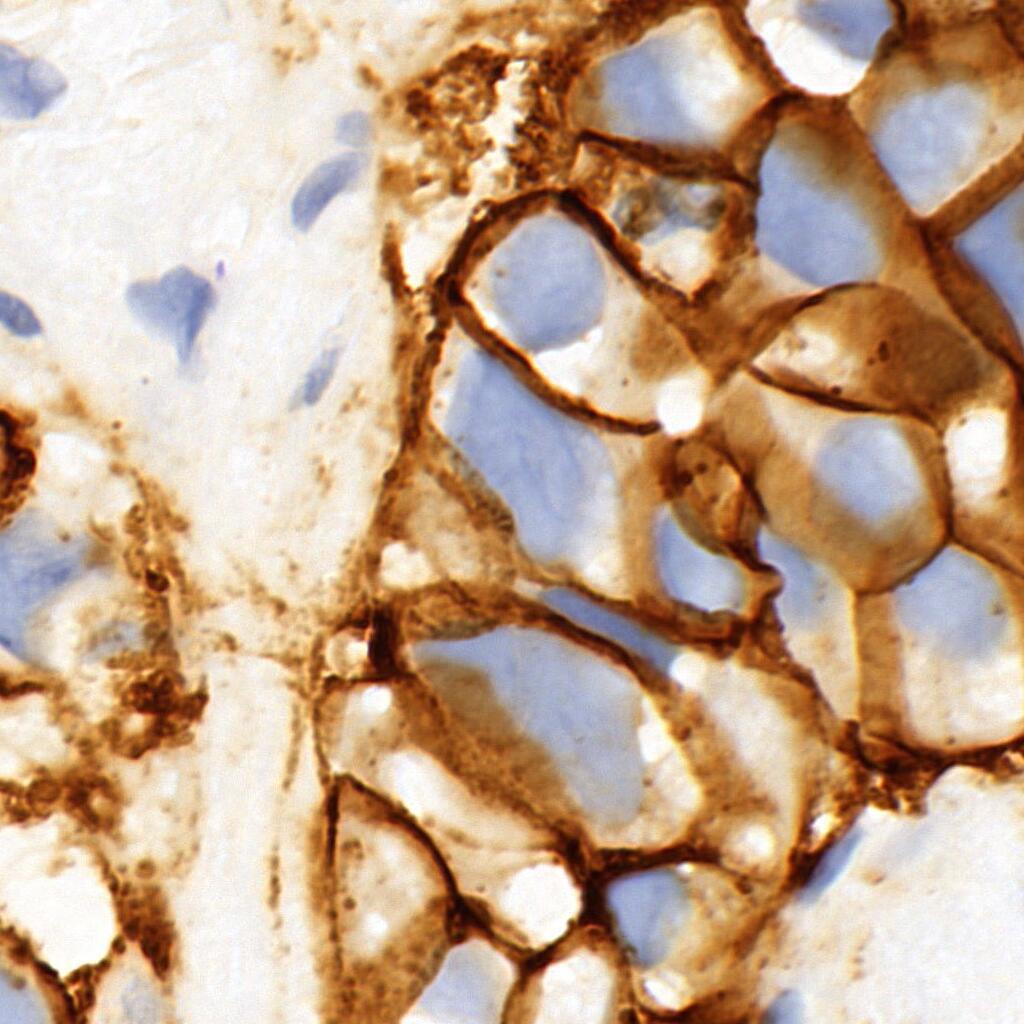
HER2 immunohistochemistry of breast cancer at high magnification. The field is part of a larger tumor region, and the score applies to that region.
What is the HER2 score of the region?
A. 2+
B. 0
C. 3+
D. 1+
C. 3+